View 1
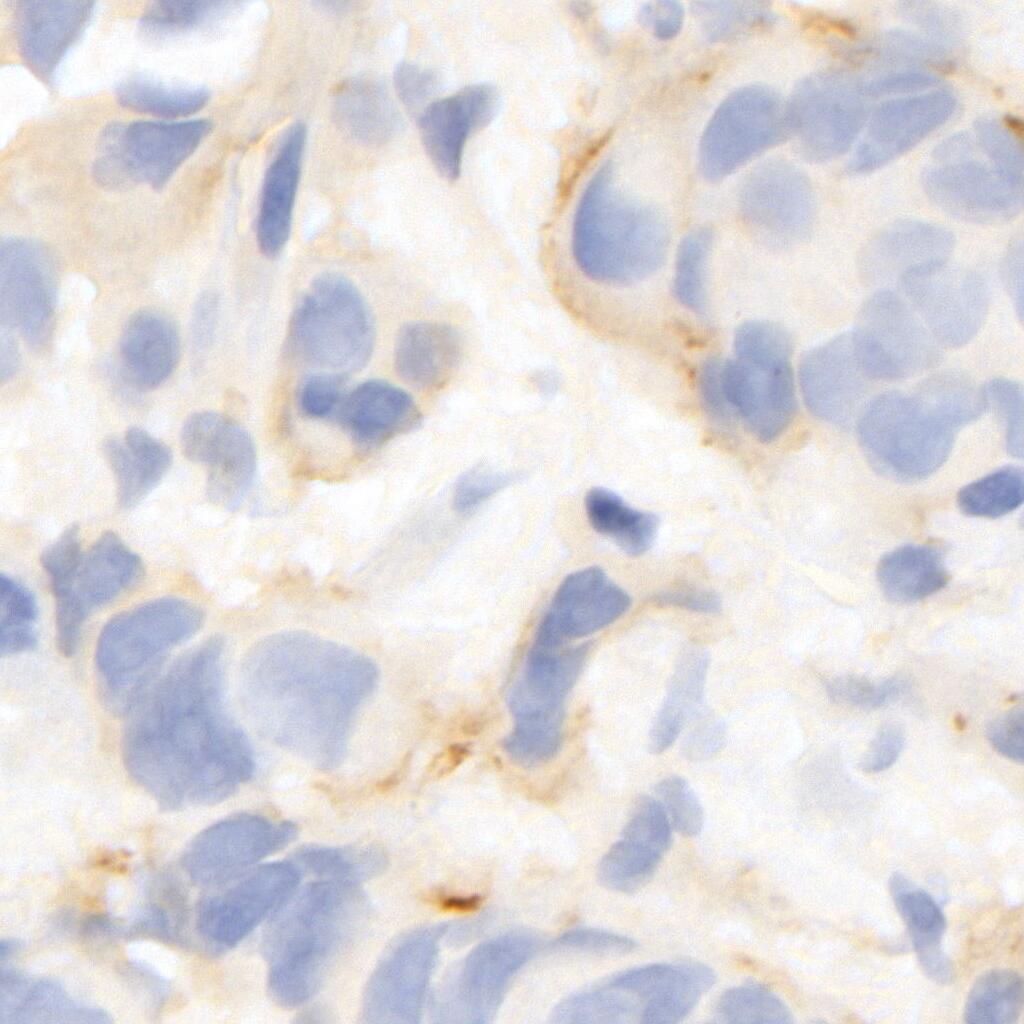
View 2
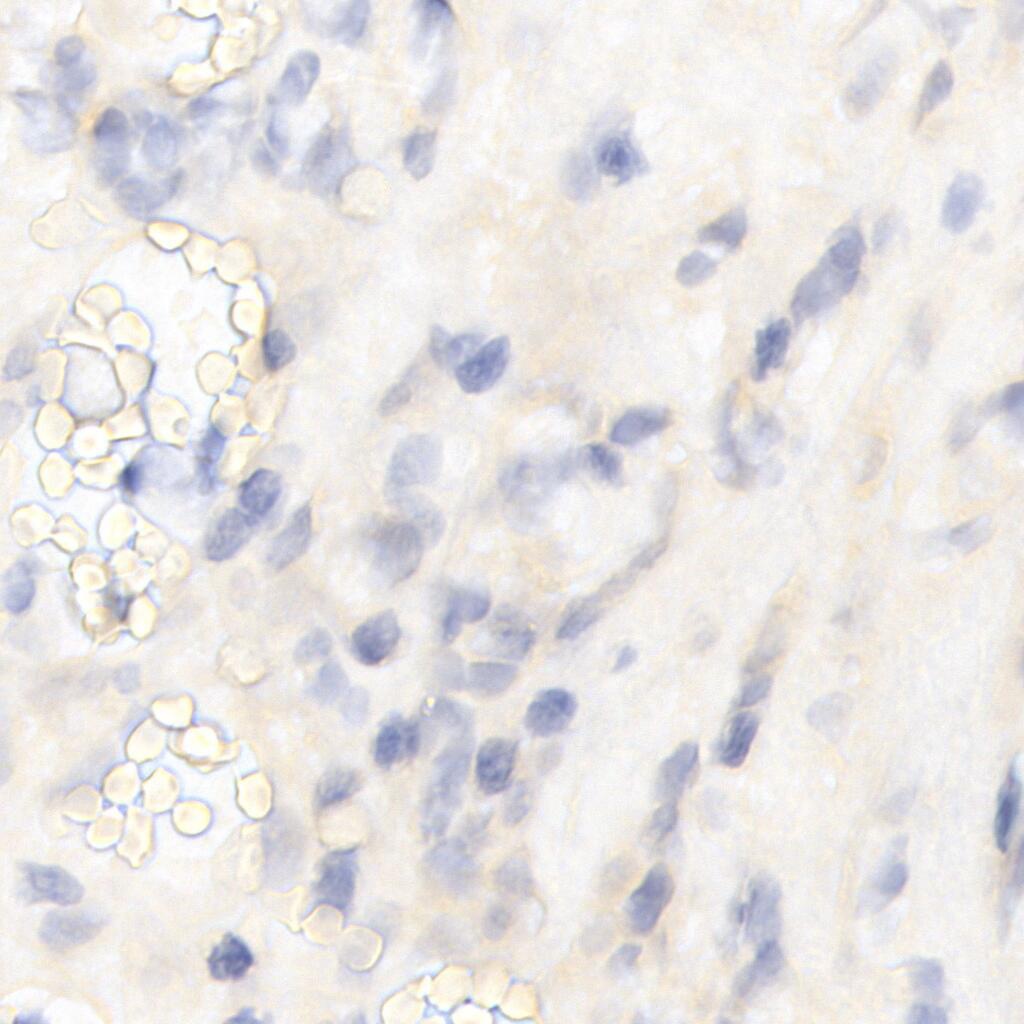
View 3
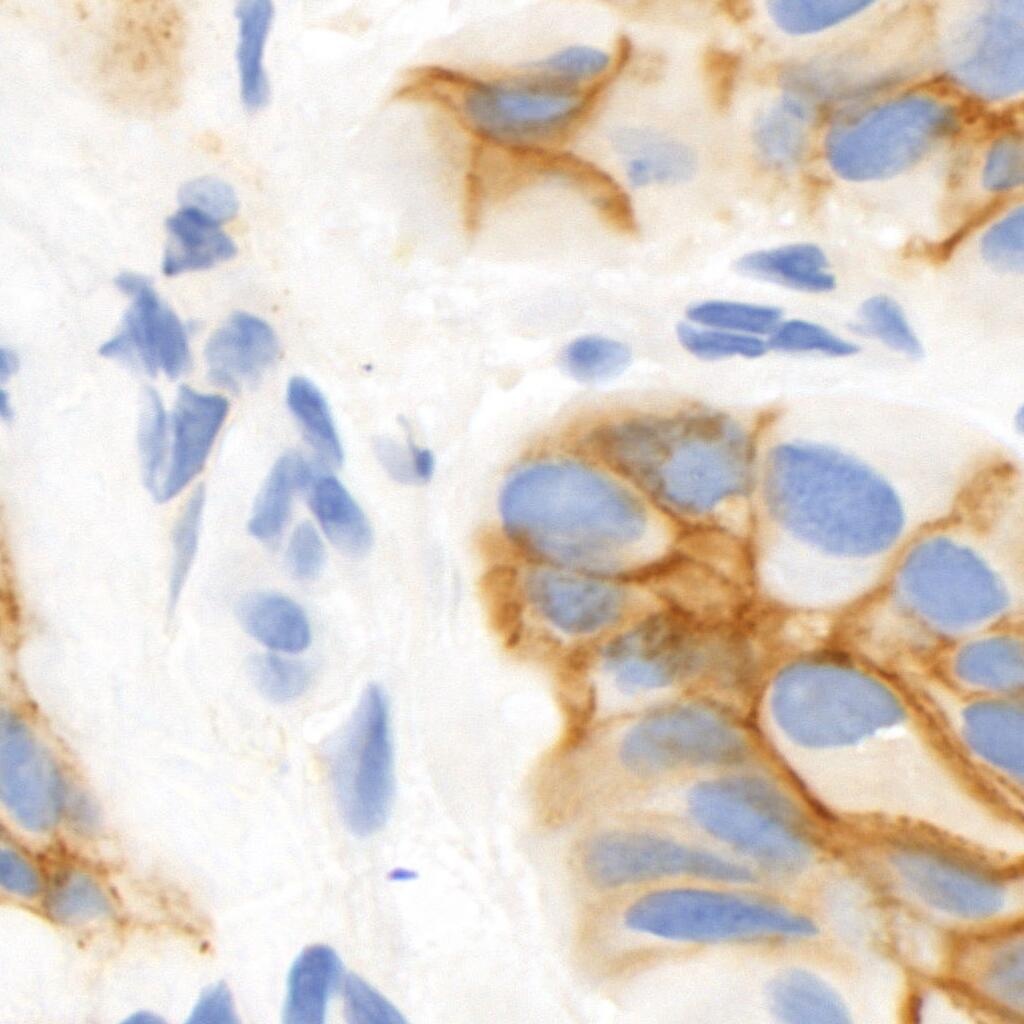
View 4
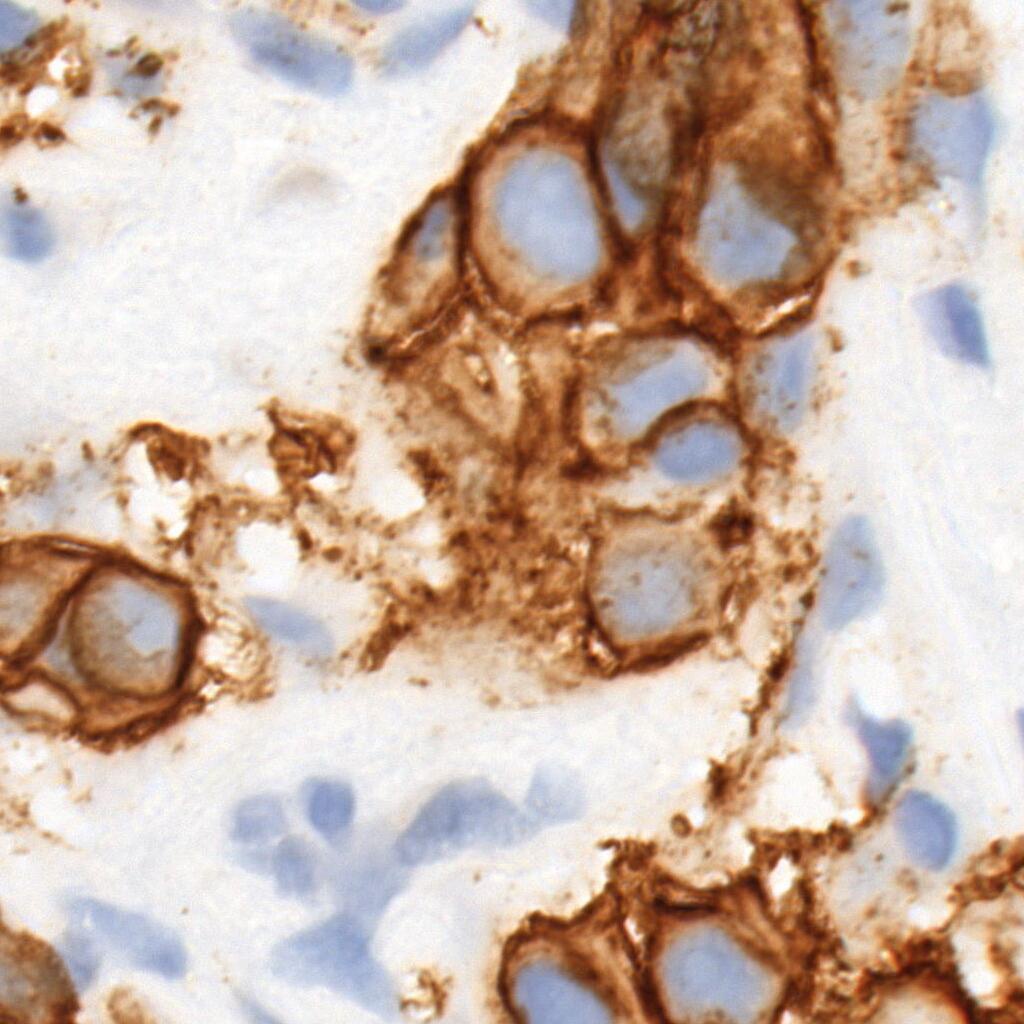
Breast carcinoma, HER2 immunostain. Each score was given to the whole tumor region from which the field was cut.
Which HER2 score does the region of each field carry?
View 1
IHC score of the tumor region: 1+, negative.
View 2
Region's HER2 IHC score: 0, negative.
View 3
The region scores 2+, a score defined as weak to moderate circumferential membrane staining in over 10% of tumor cells. The result is equivocal.
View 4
The region is positive for HER2 by immunohistochemistry (score 3+).